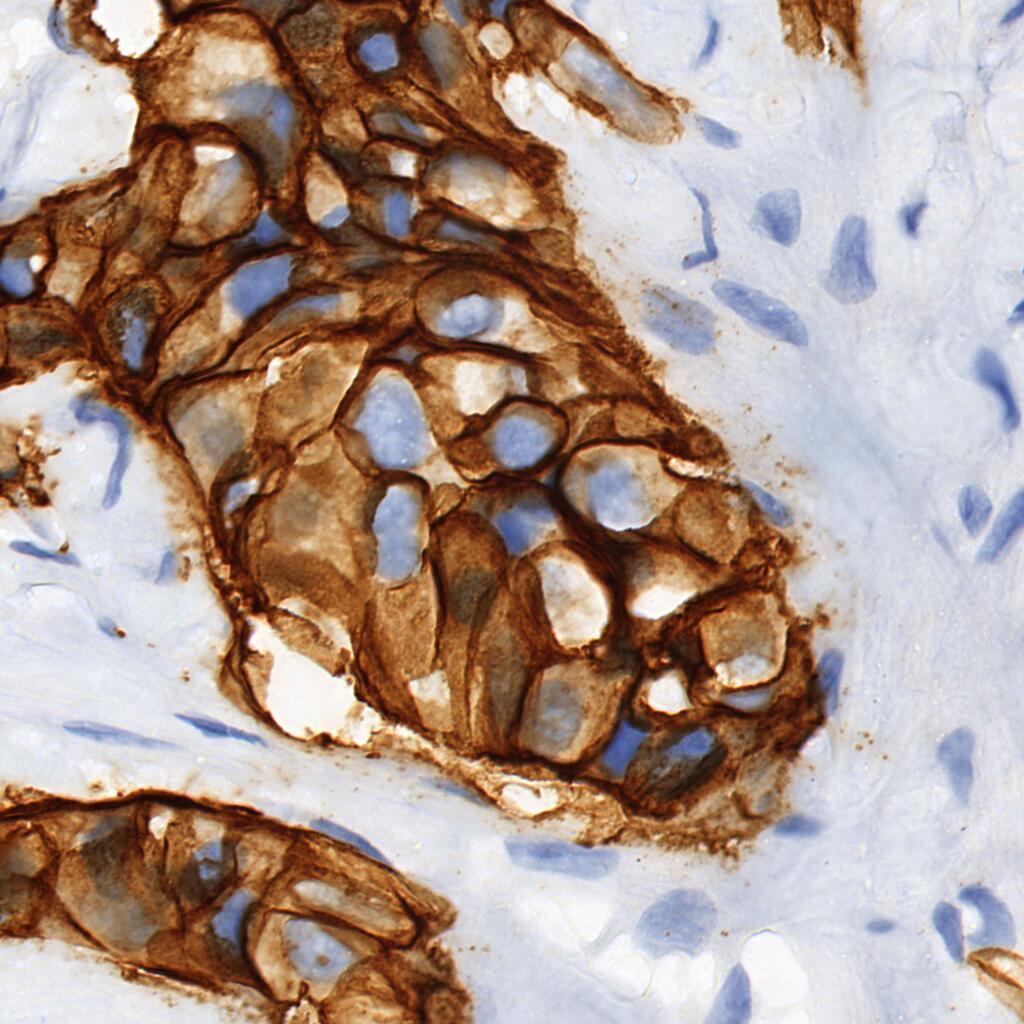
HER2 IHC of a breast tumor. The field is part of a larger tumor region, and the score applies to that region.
HER2 score of the region: 3+
Interpretation: positive